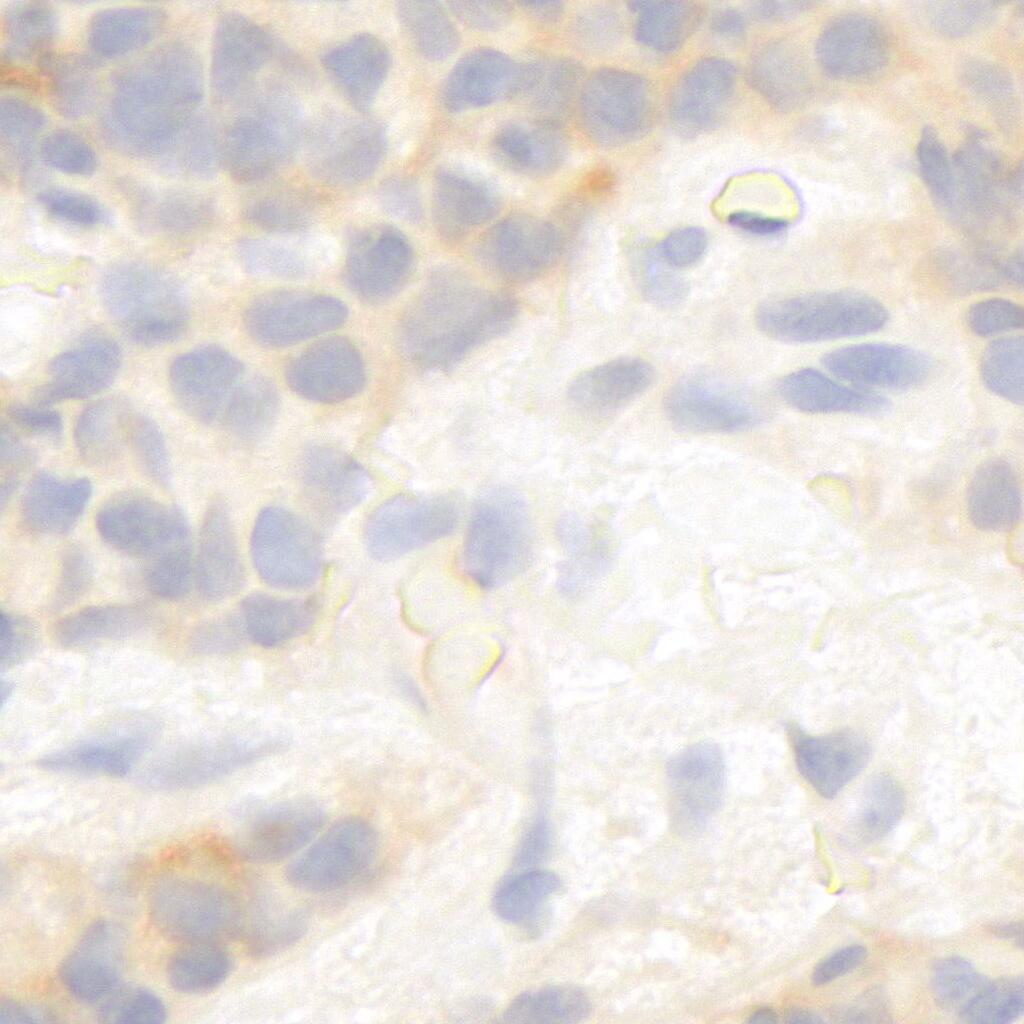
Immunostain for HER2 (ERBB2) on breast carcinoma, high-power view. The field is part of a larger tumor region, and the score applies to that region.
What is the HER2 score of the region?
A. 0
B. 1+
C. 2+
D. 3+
A. 0